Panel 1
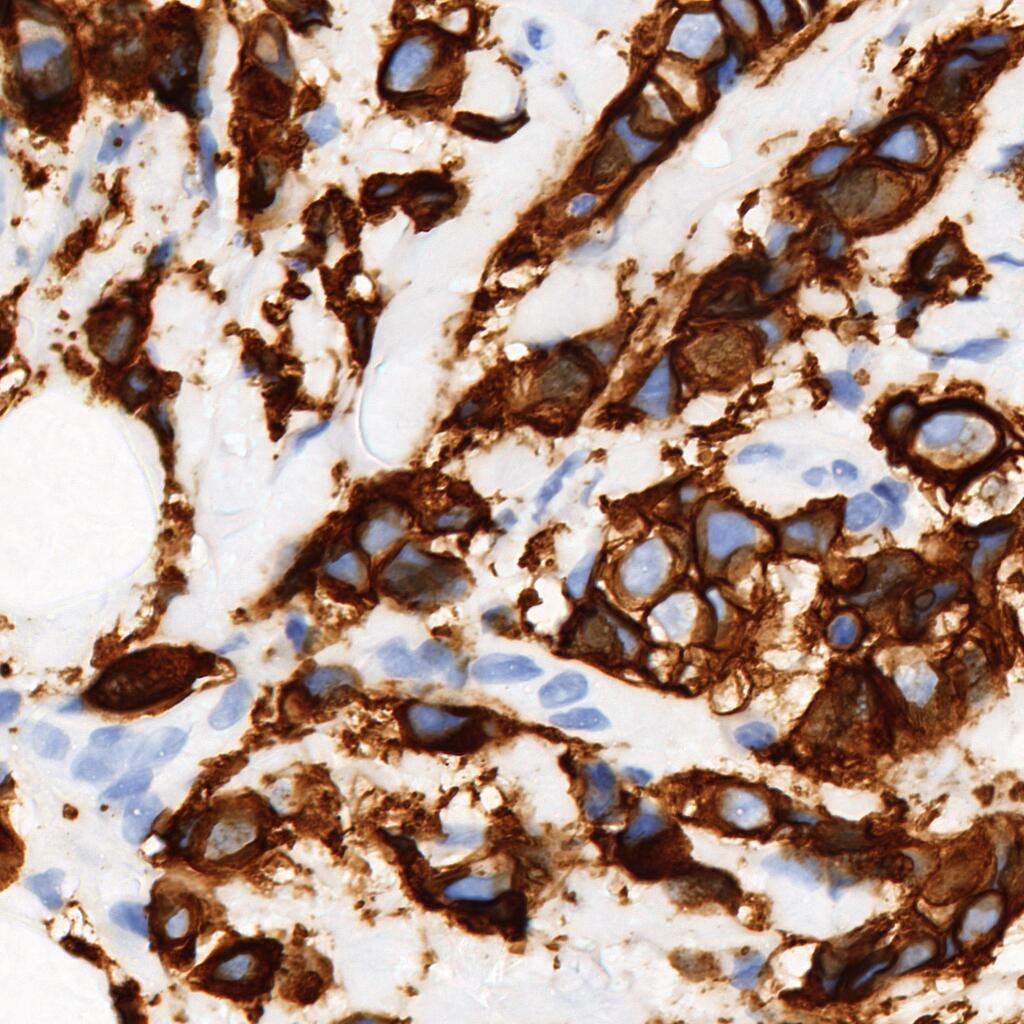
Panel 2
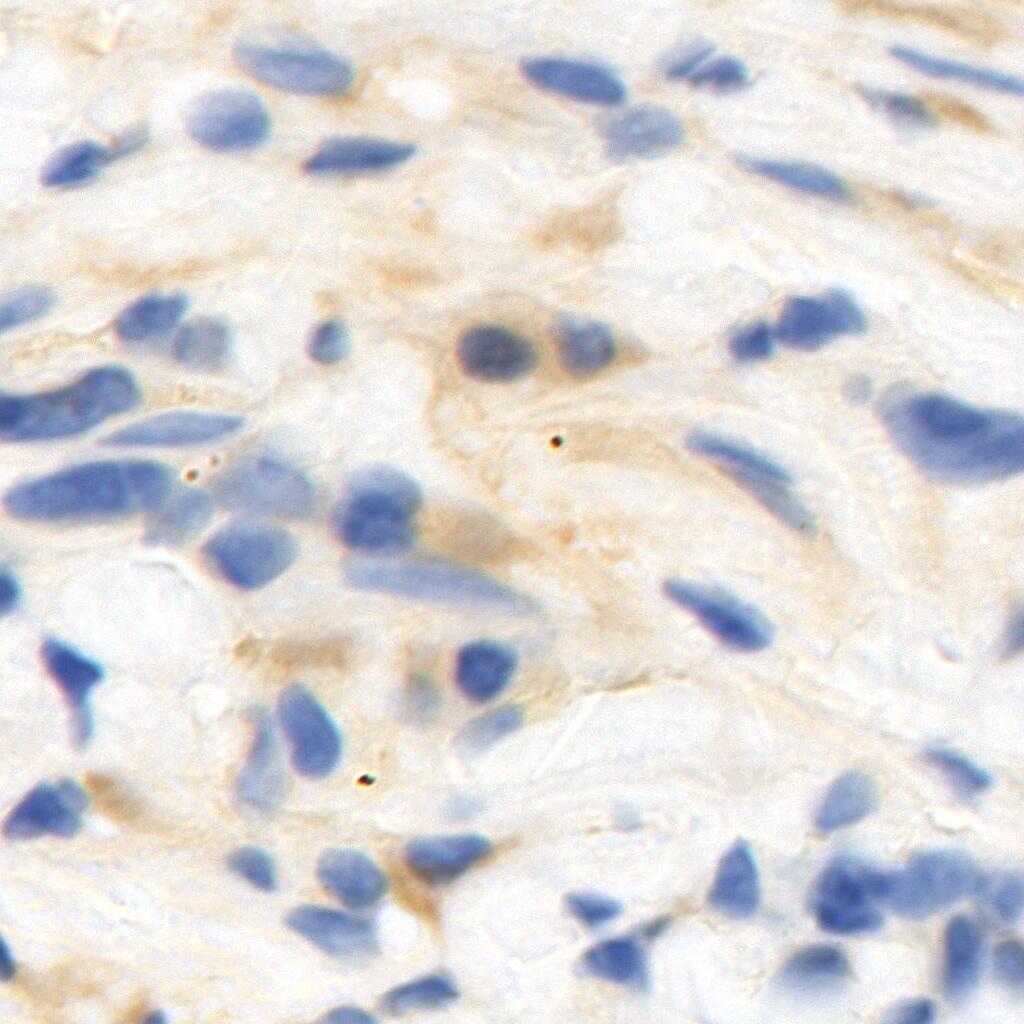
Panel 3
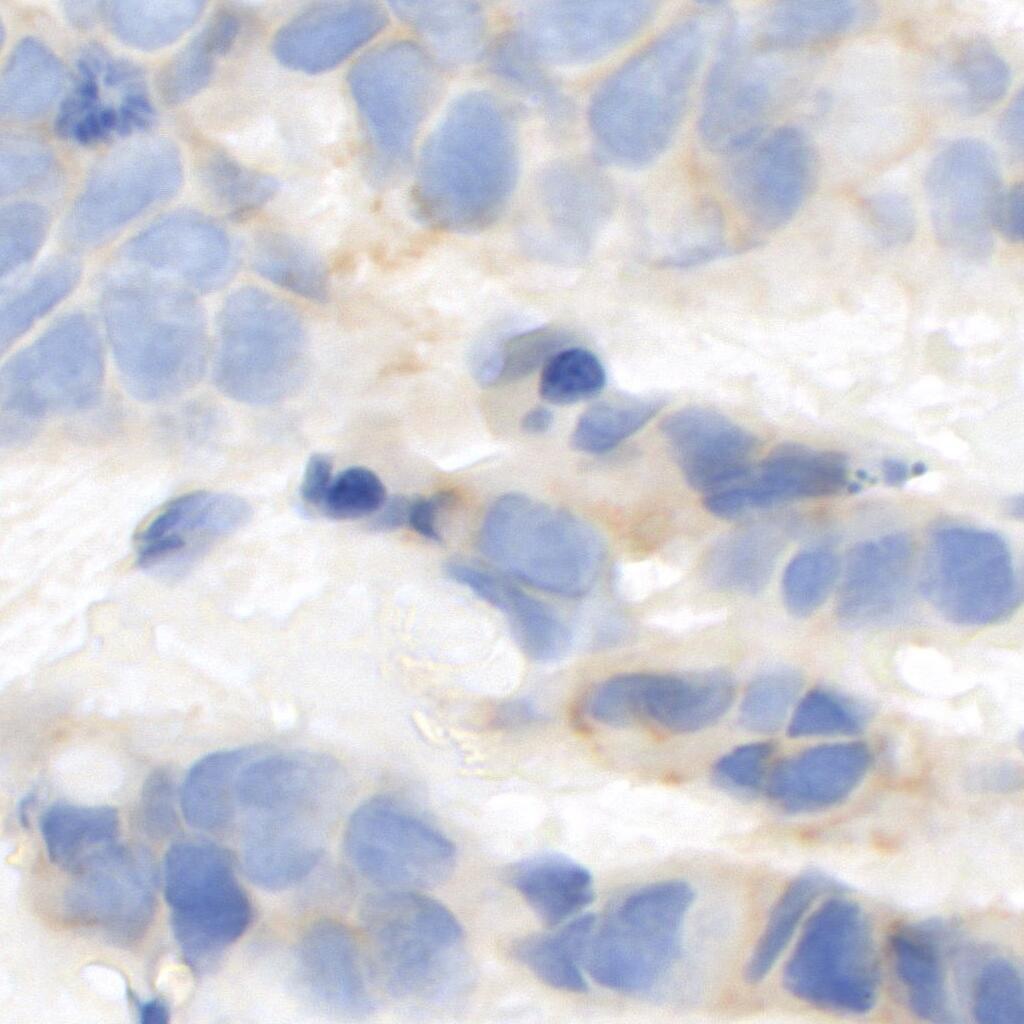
Breast cancer tissue stained for HER2.
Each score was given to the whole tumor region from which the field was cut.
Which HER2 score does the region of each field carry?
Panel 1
IHC score of the tumor region: 3+, positive. This score means intense, complete circumferential membrane staining in over 10% of tumor cells.
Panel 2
The region is negative for HER2 by immunohistochemistry (score 0).
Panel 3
The region is negative for HER2 by immunohistochemistry (score 1+).